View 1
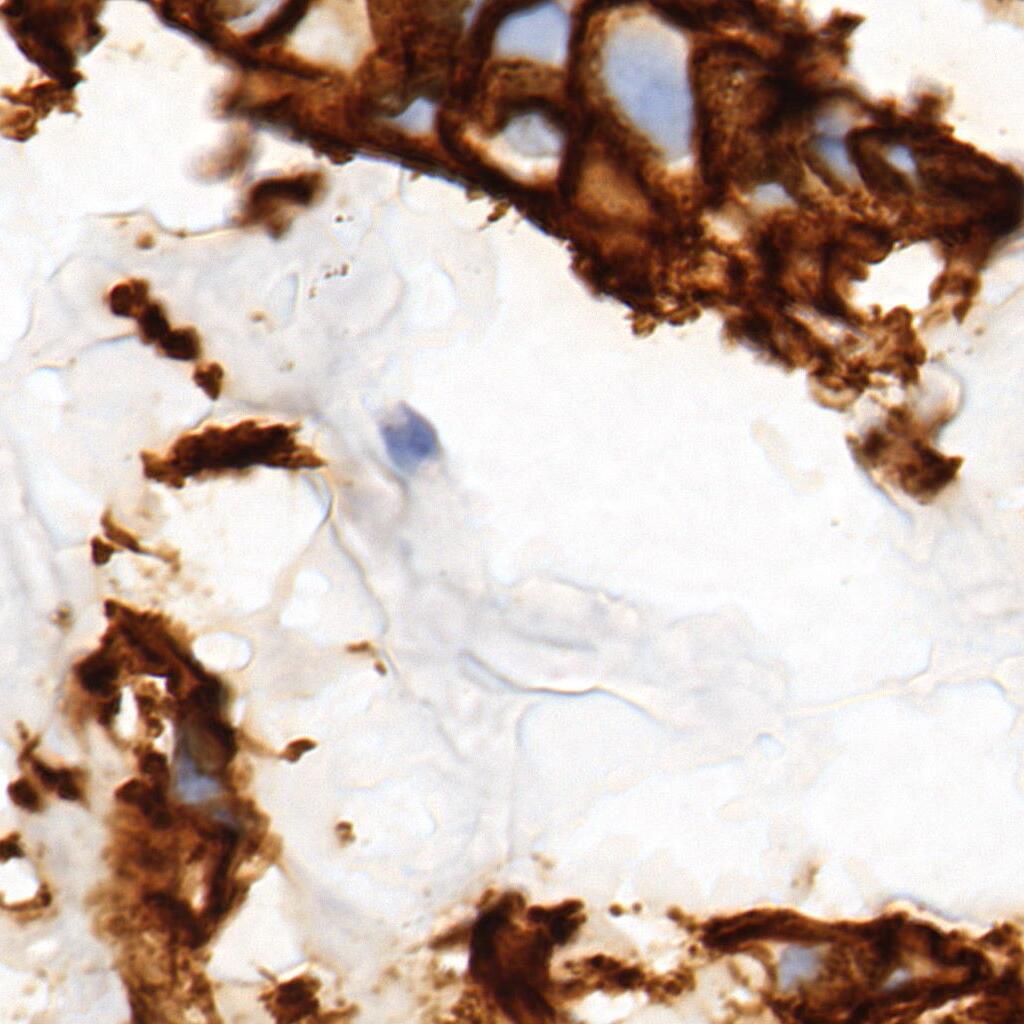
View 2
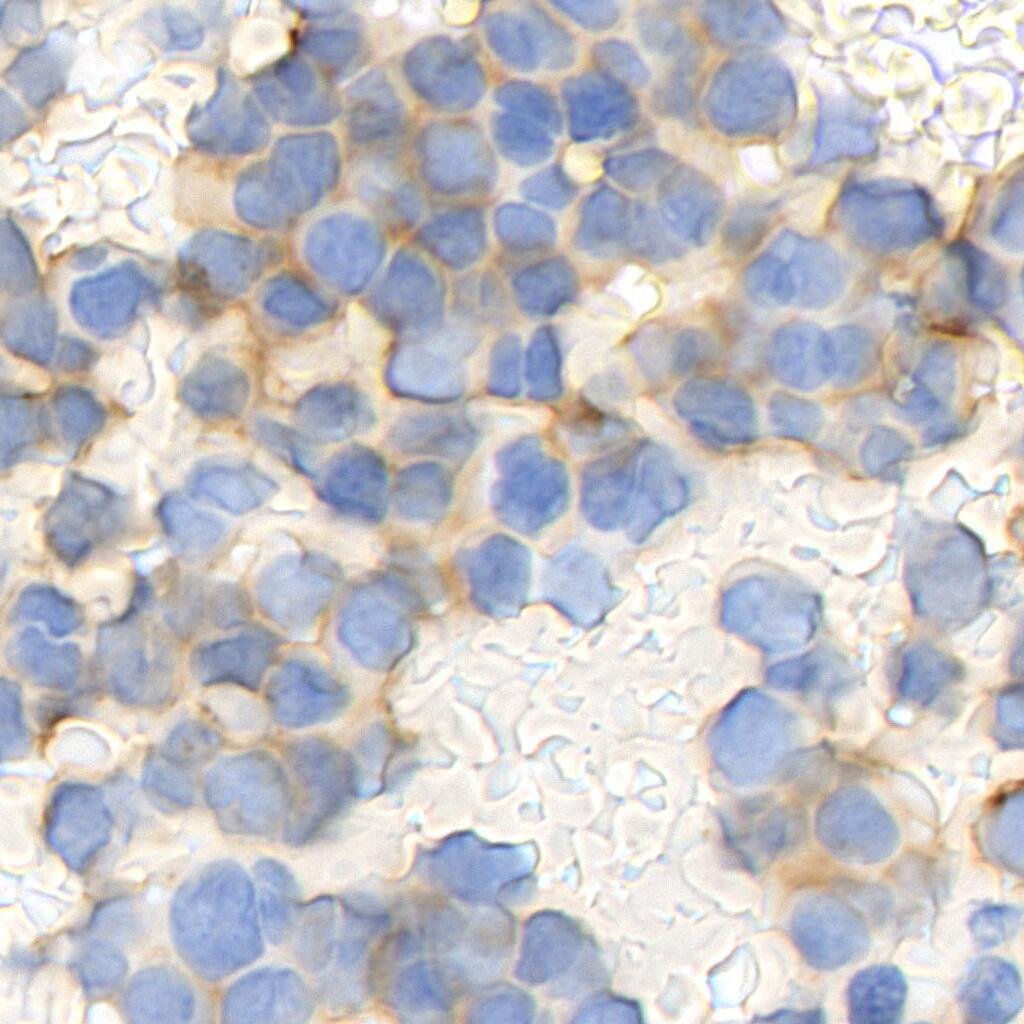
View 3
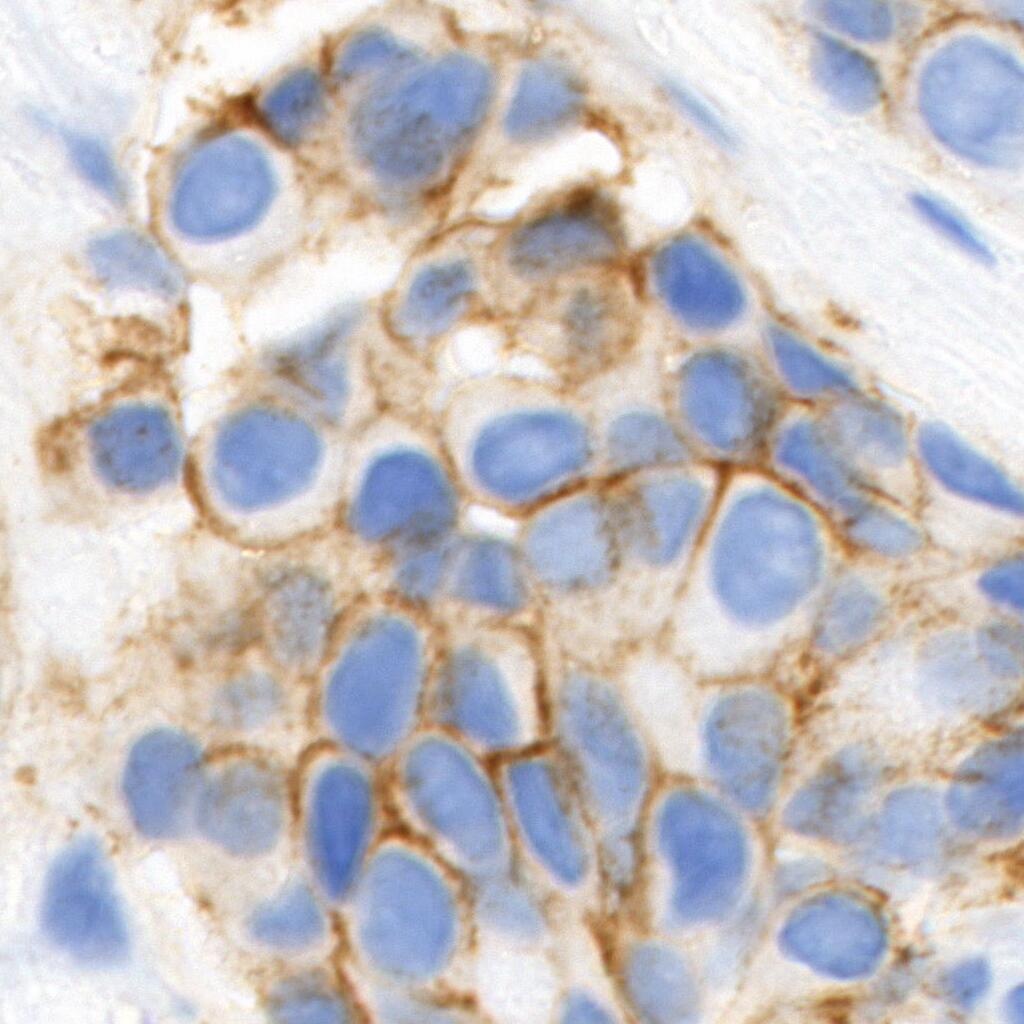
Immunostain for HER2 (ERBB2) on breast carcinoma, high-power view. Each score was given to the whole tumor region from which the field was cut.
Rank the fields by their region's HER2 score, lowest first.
View 2 (1+), View 3 (2+), View 1 (3+).
View 1: positive.
View 2: negative.
View 3: equivocal.